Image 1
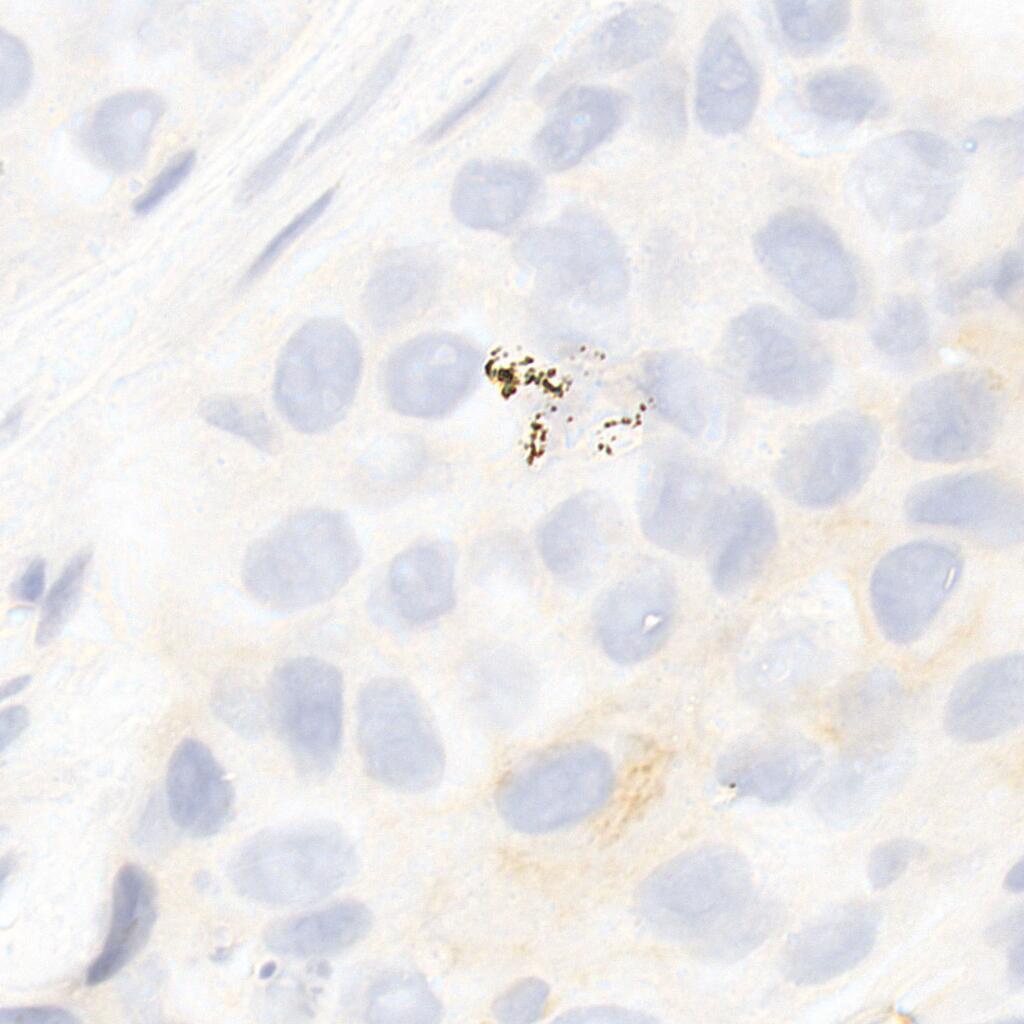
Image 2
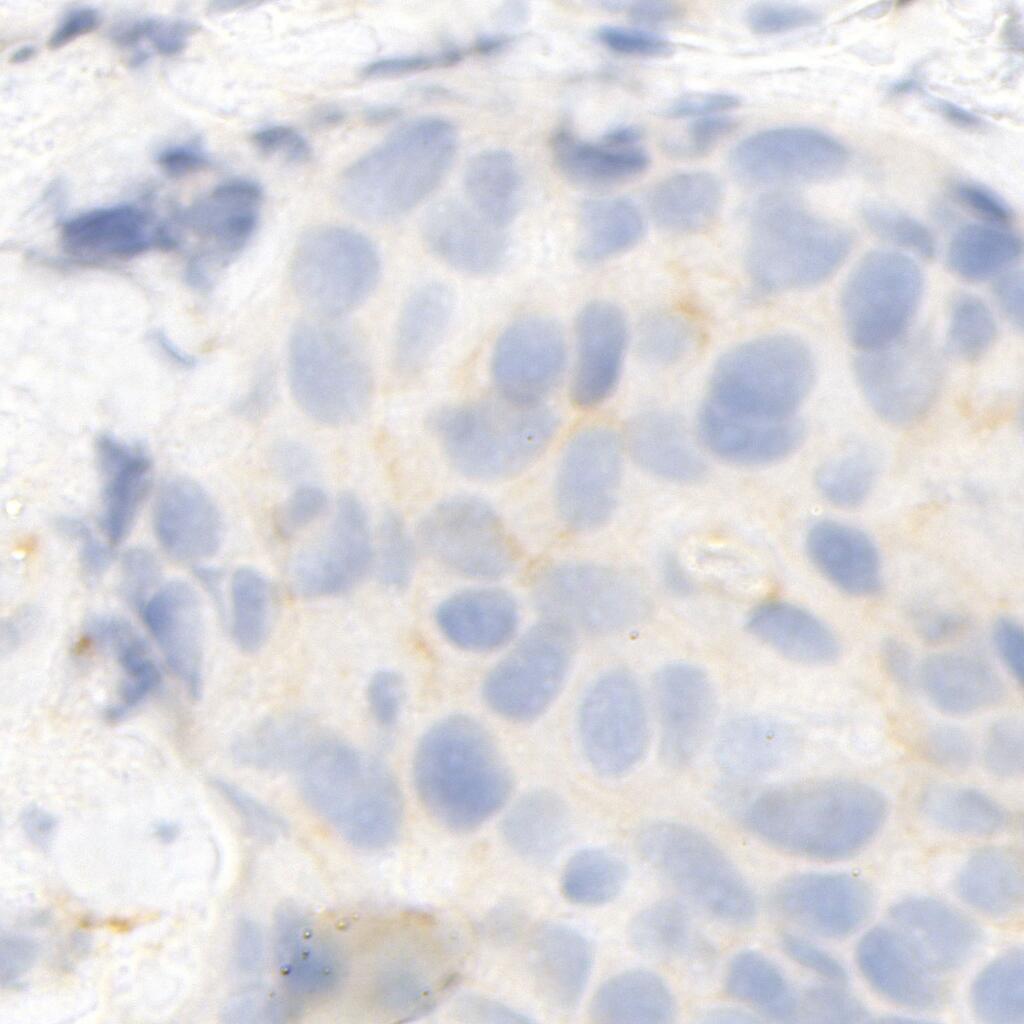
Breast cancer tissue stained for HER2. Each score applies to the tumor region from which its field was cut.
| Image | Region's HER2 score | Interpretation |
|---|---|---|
| 1 | 0 | negative |
| 2 | 0 | negative |